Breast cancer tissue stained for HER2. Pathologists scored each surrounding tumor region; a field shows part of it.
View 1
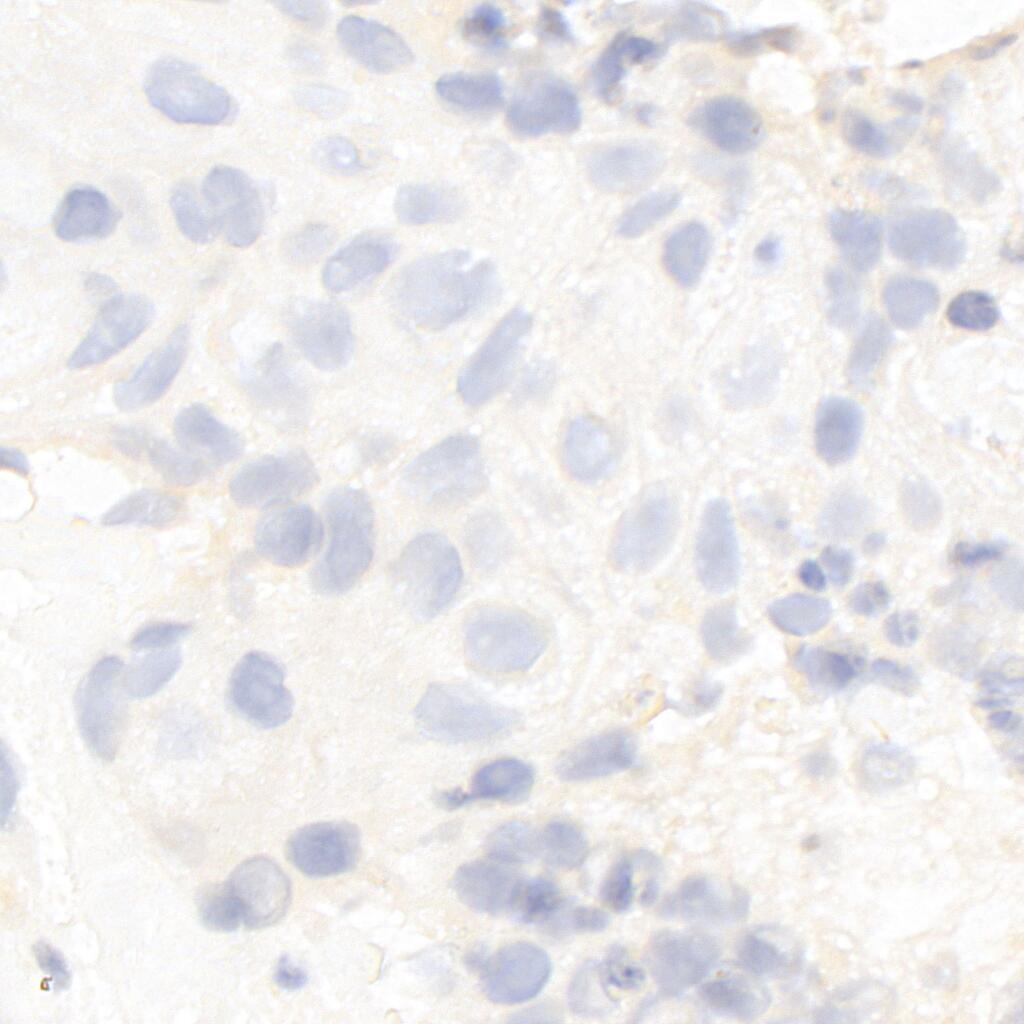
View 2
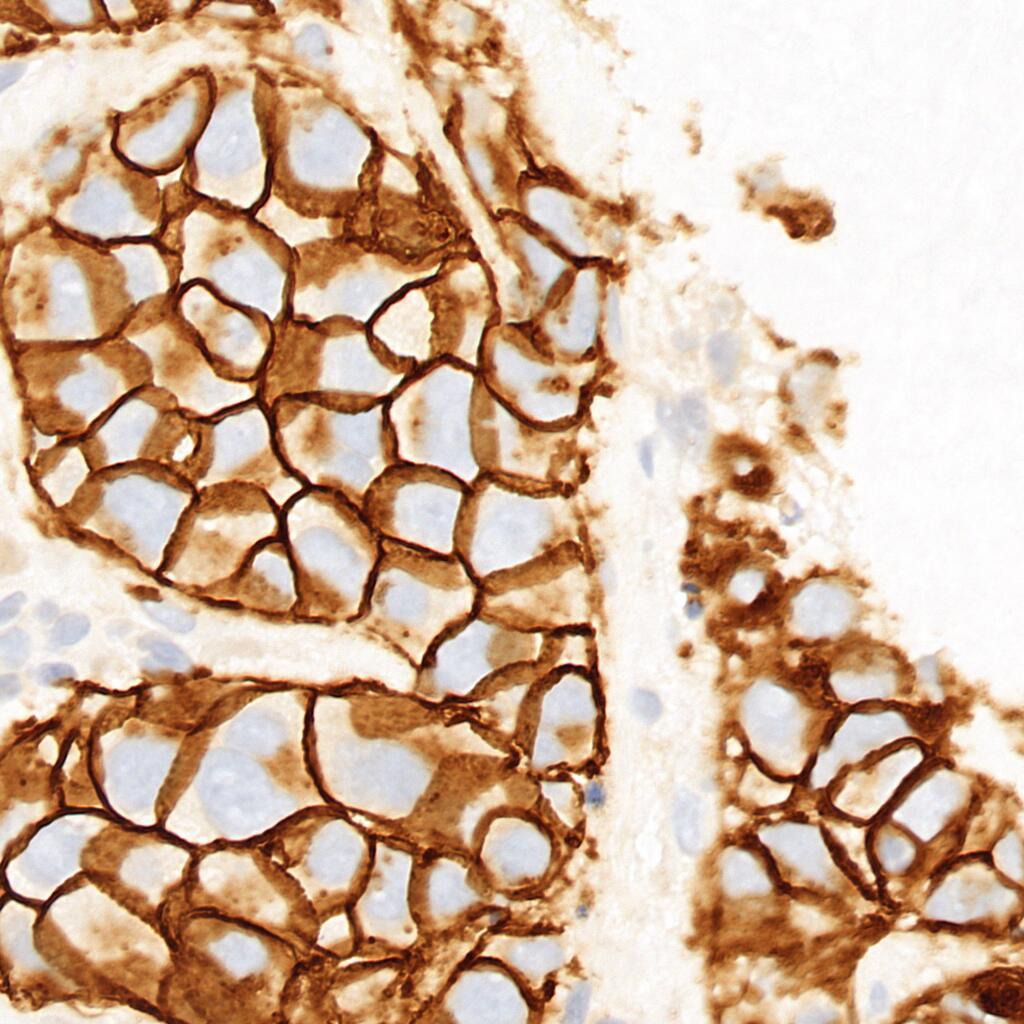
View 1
HER2 score of the region: 0
Interpretation: negative
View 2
IHC score of the tumor region: 3+
Interpretation: positive